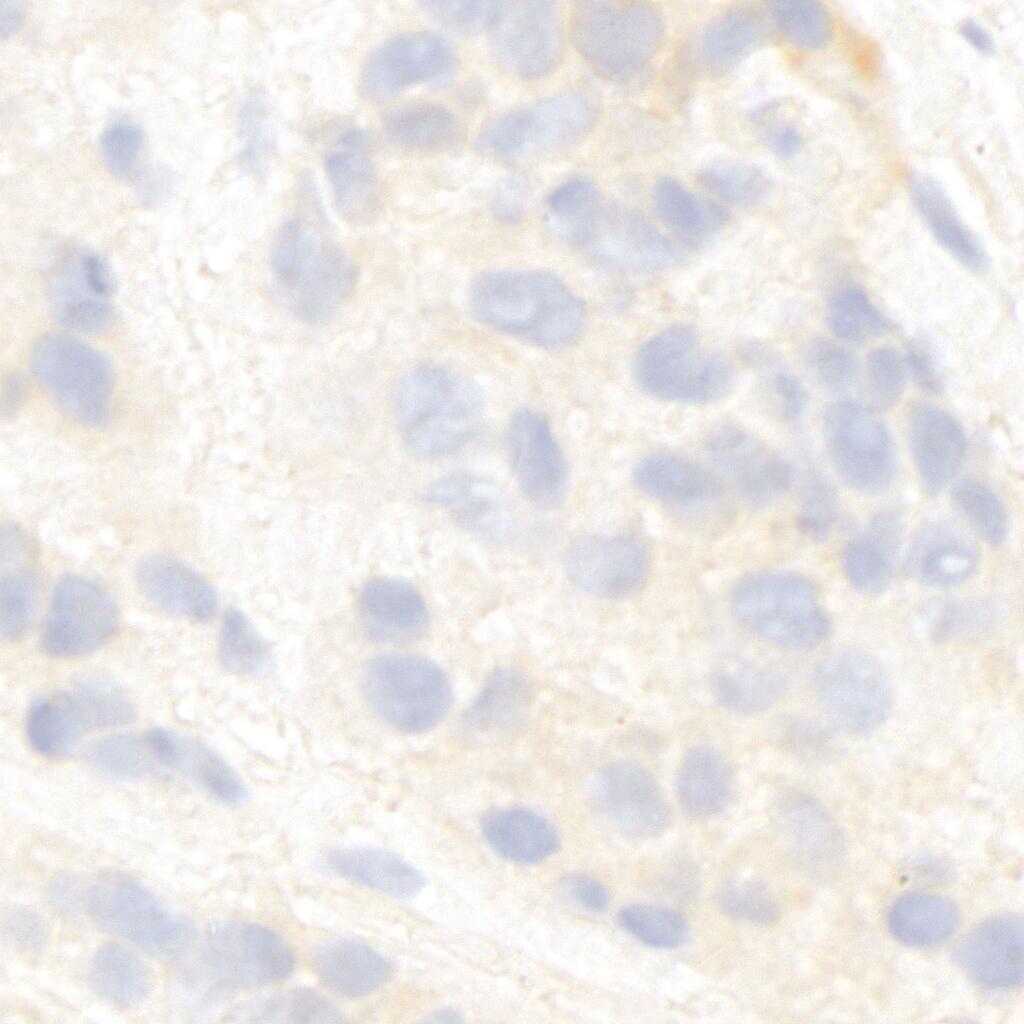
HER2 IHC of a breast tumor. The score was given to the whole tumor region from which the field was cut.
{"region_her2_ihc_score": "0", "interpretation": "negative"}